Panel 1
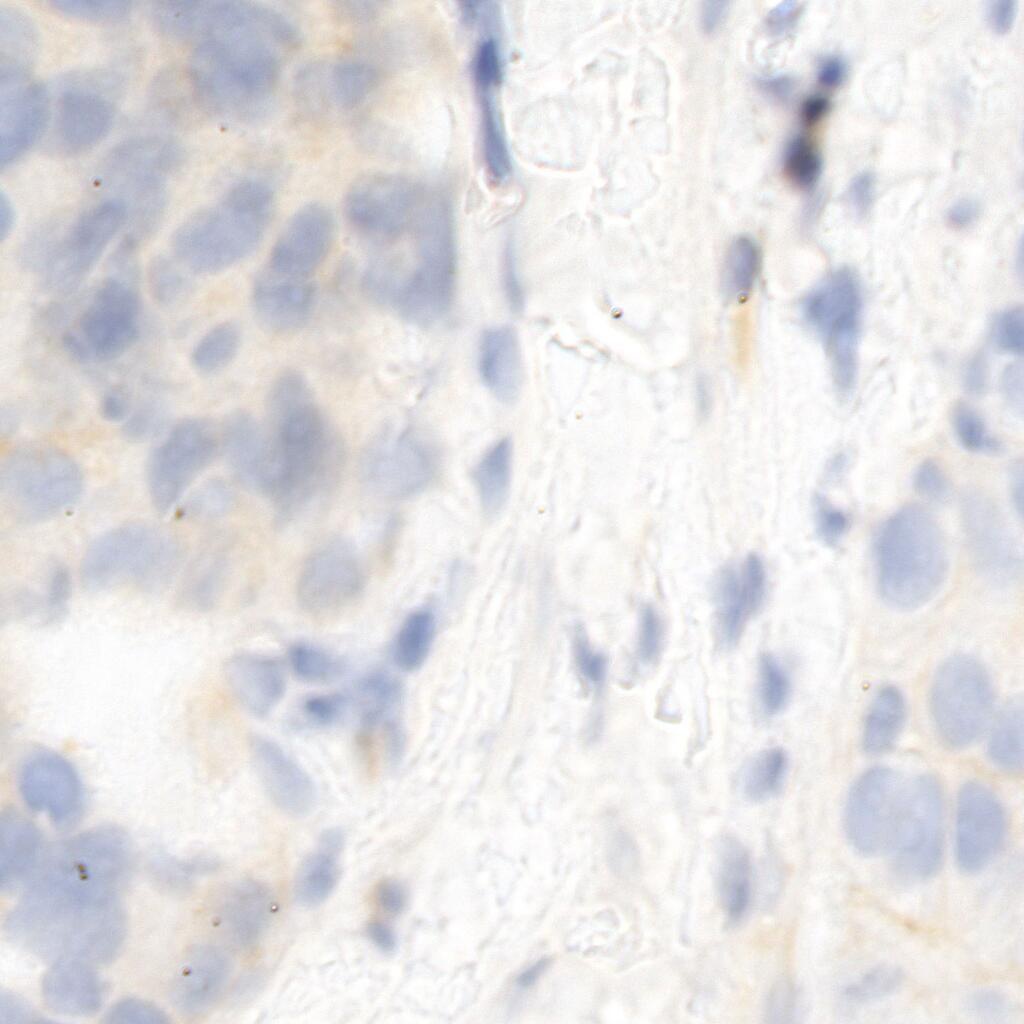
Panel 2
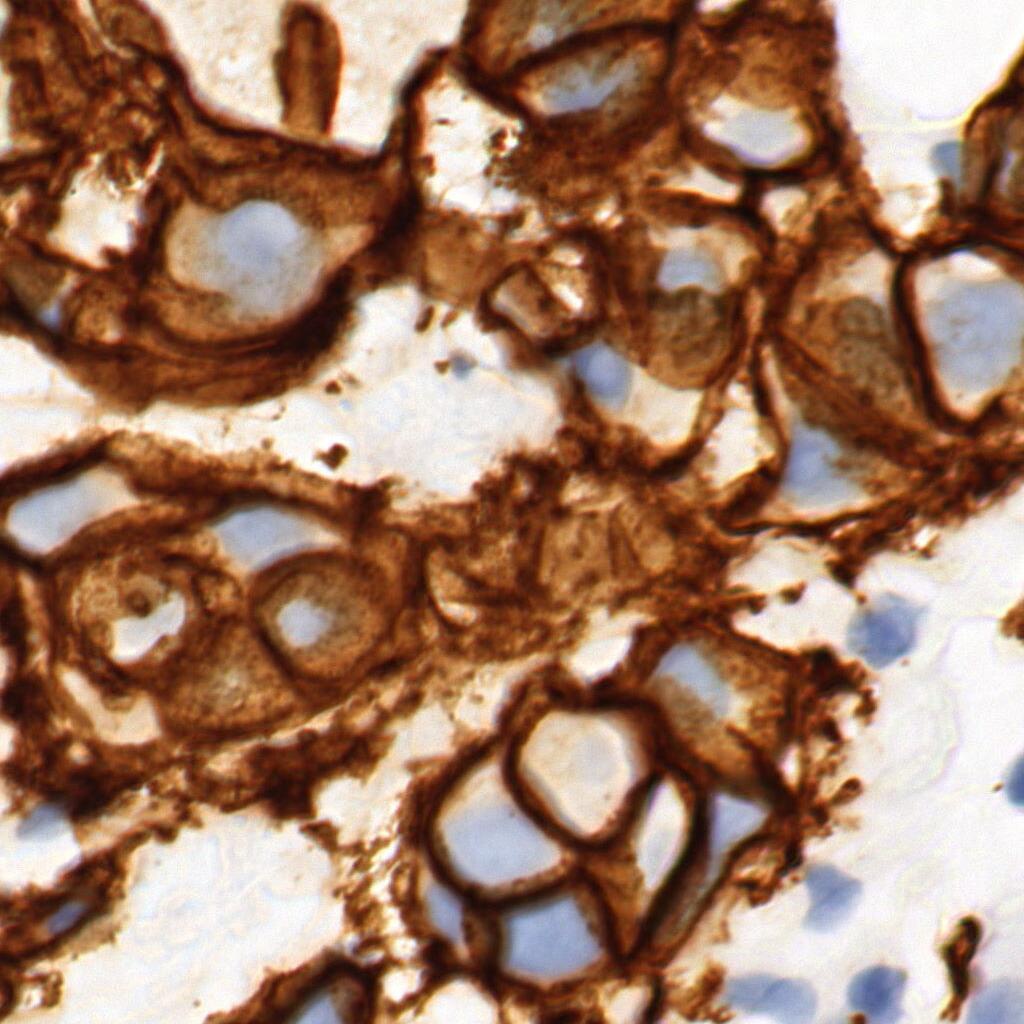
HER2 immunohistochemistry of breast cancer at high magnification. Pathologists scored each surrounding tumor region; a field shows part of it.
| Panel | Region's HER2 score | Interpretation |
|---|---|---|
| 1 | 0 | negative |
| 2 | 3+ | positive |